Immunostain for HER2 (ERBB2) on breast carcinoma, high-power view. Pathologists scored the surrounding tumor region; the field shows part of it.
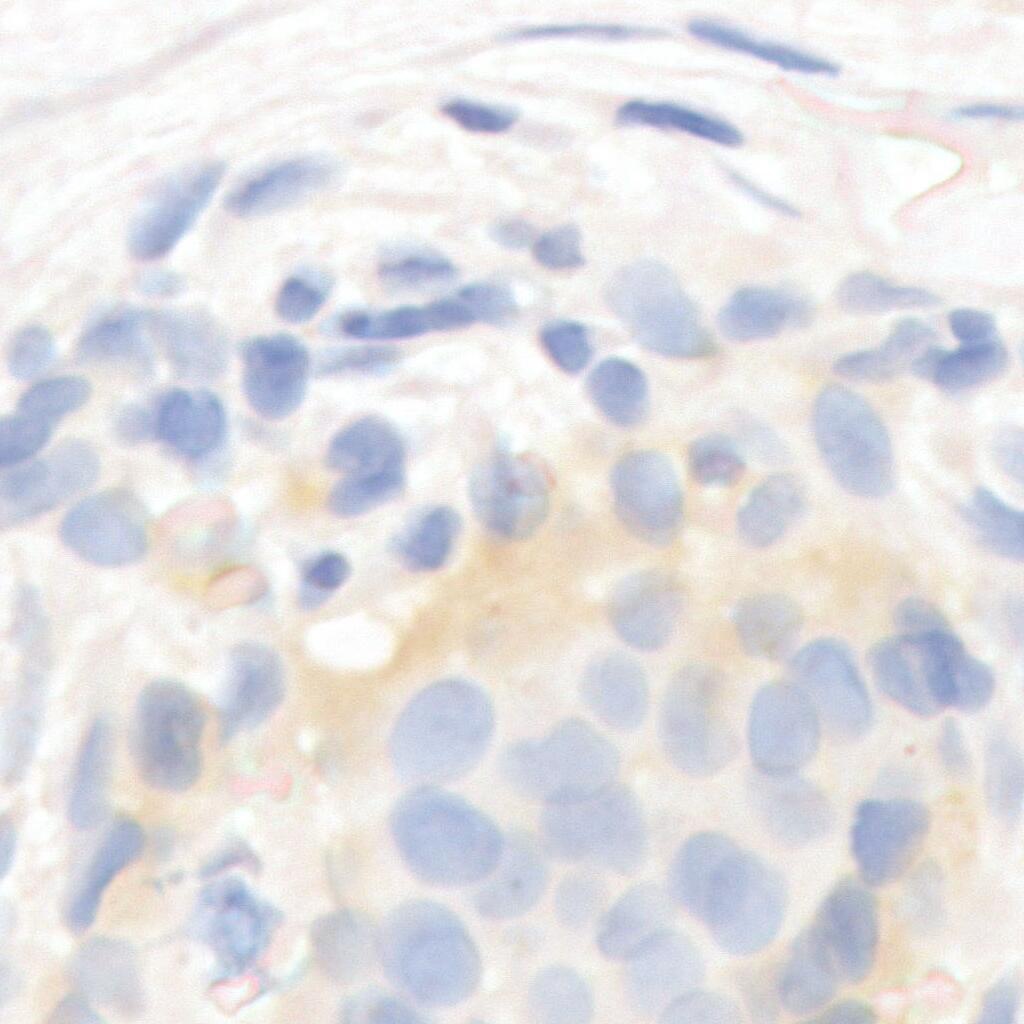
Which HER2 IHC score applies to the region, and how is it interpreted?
Region's HER2 IHC score: 0 (negative).